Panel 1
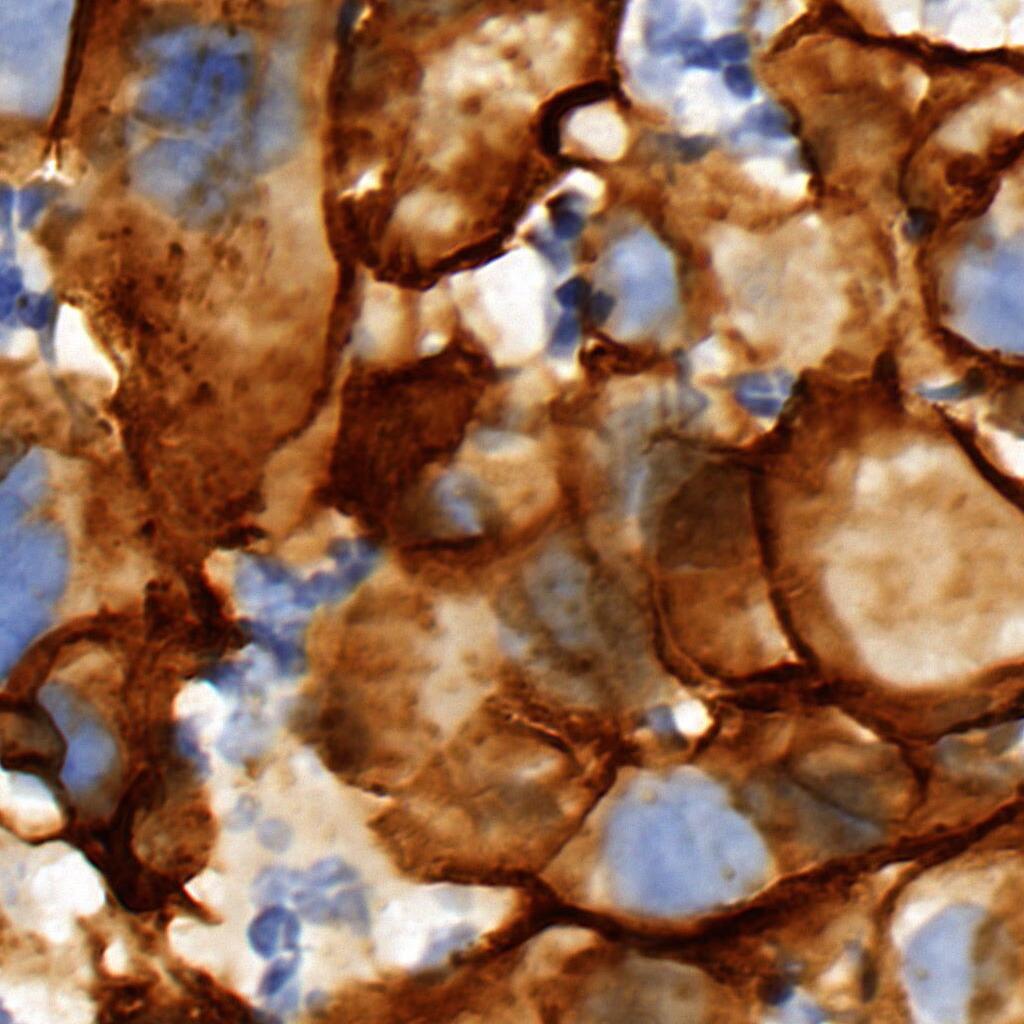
HER2 IHC of a breast tumor.
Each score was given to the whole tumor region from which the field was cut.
{"region_her2_ihc_score": "3+", "interpretation": "positive"}
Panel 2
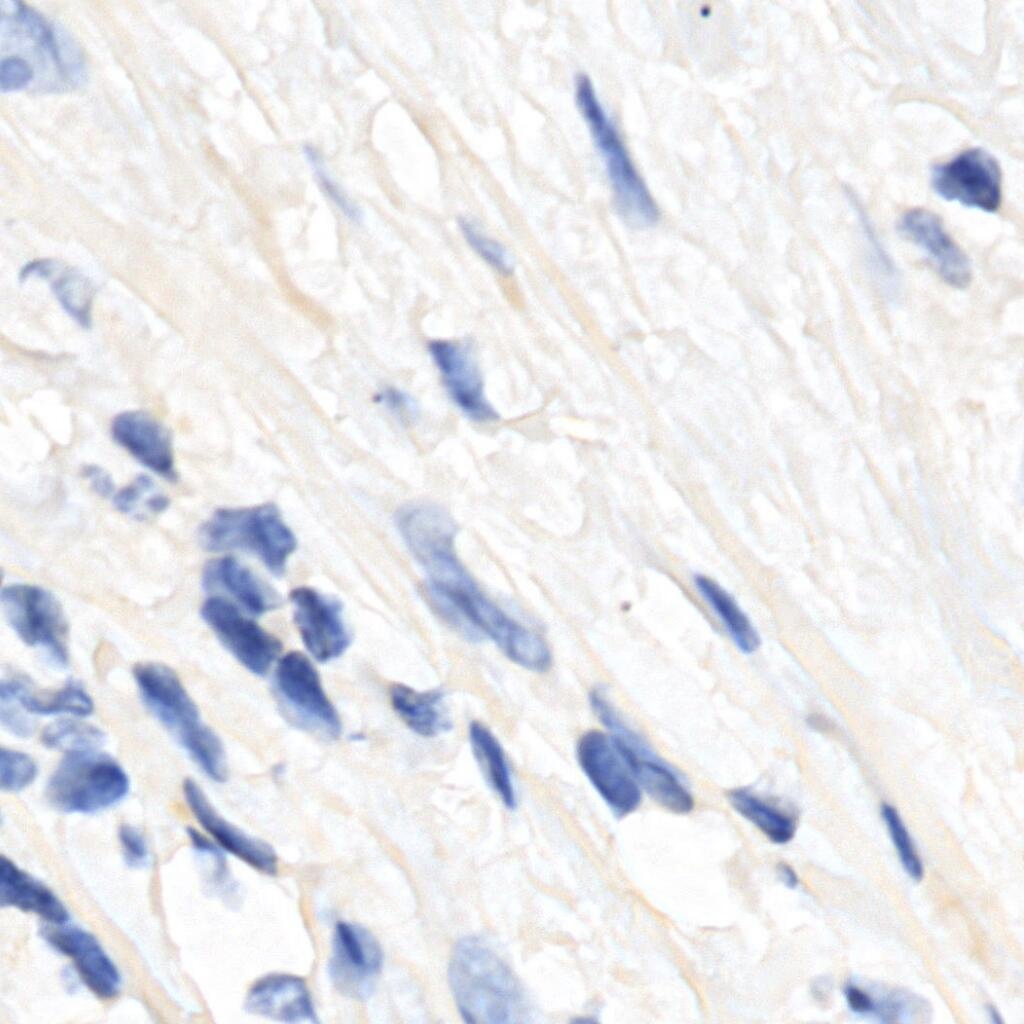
{"region_her2_ihc_score": "0", "interpretation": "negative"}
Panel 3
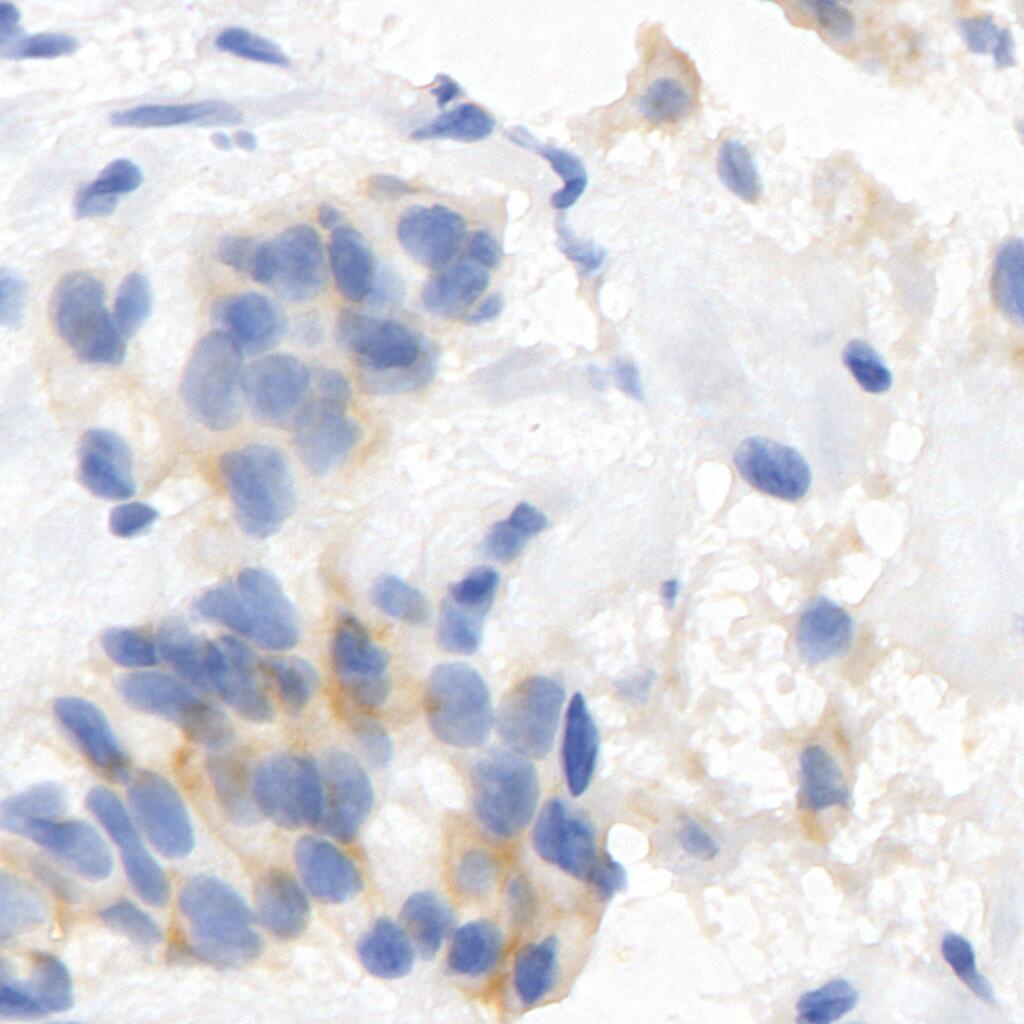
{"region_her2_ihc_score": "1+", "interpretation": "negative"}